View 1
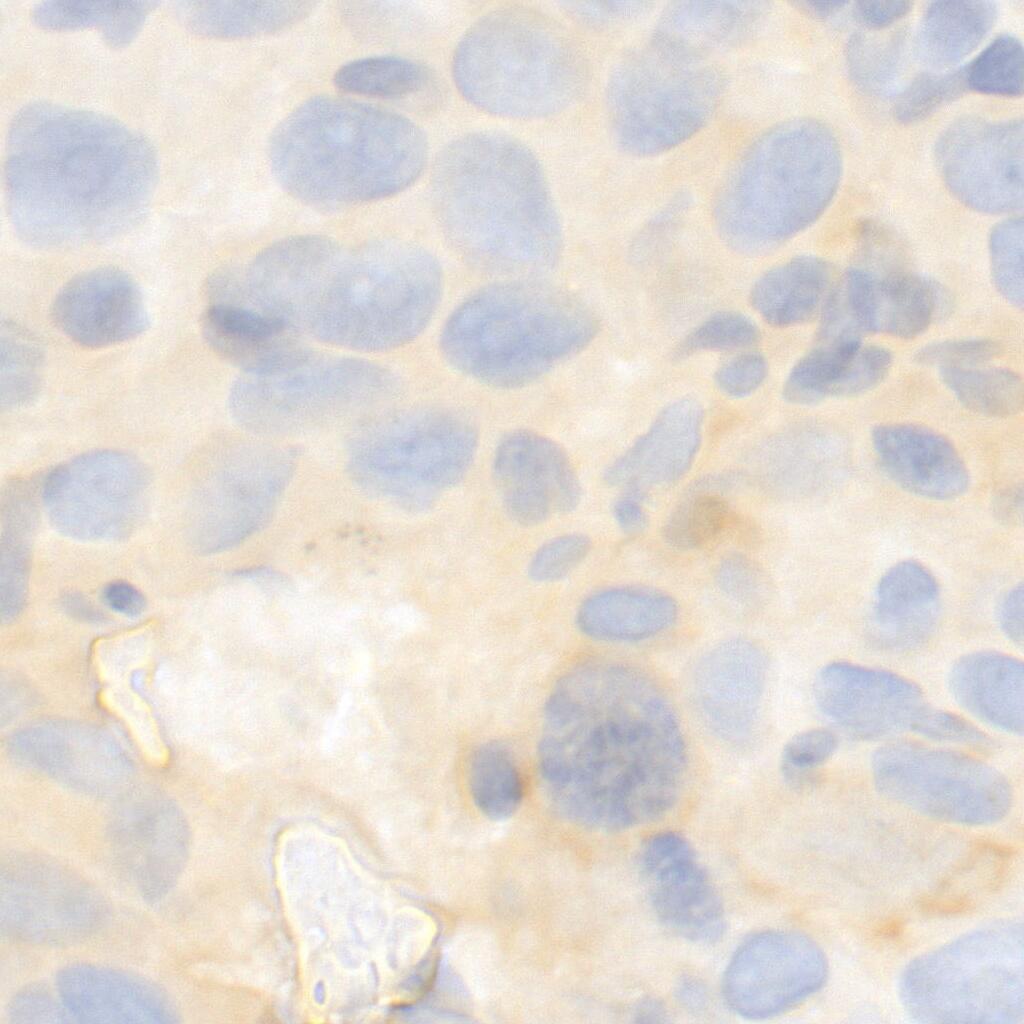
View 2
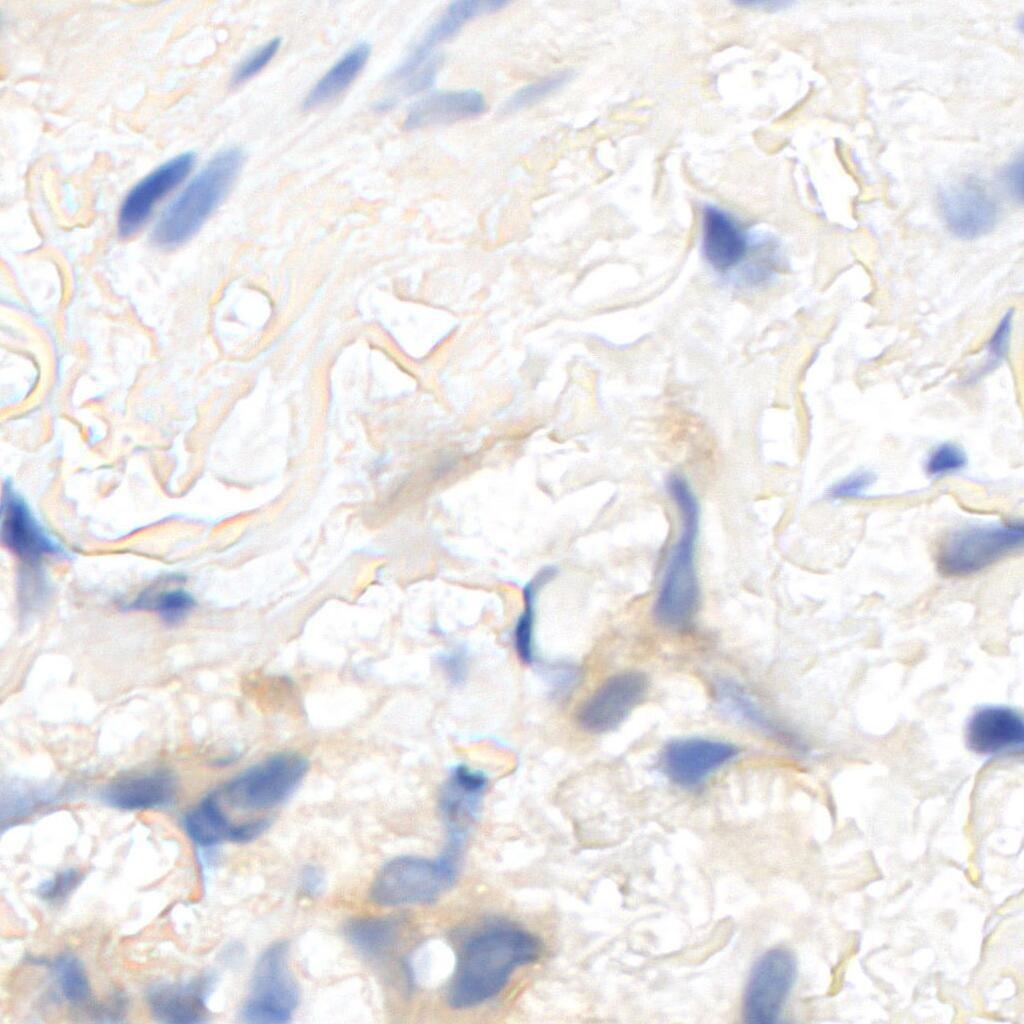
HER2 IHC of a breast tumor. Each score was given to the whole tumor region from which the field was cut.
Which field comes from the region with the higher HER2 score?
The region of View 1 (1+) scores higher than the region of View 2 (0).
View 1: negative.
View 2: negative.